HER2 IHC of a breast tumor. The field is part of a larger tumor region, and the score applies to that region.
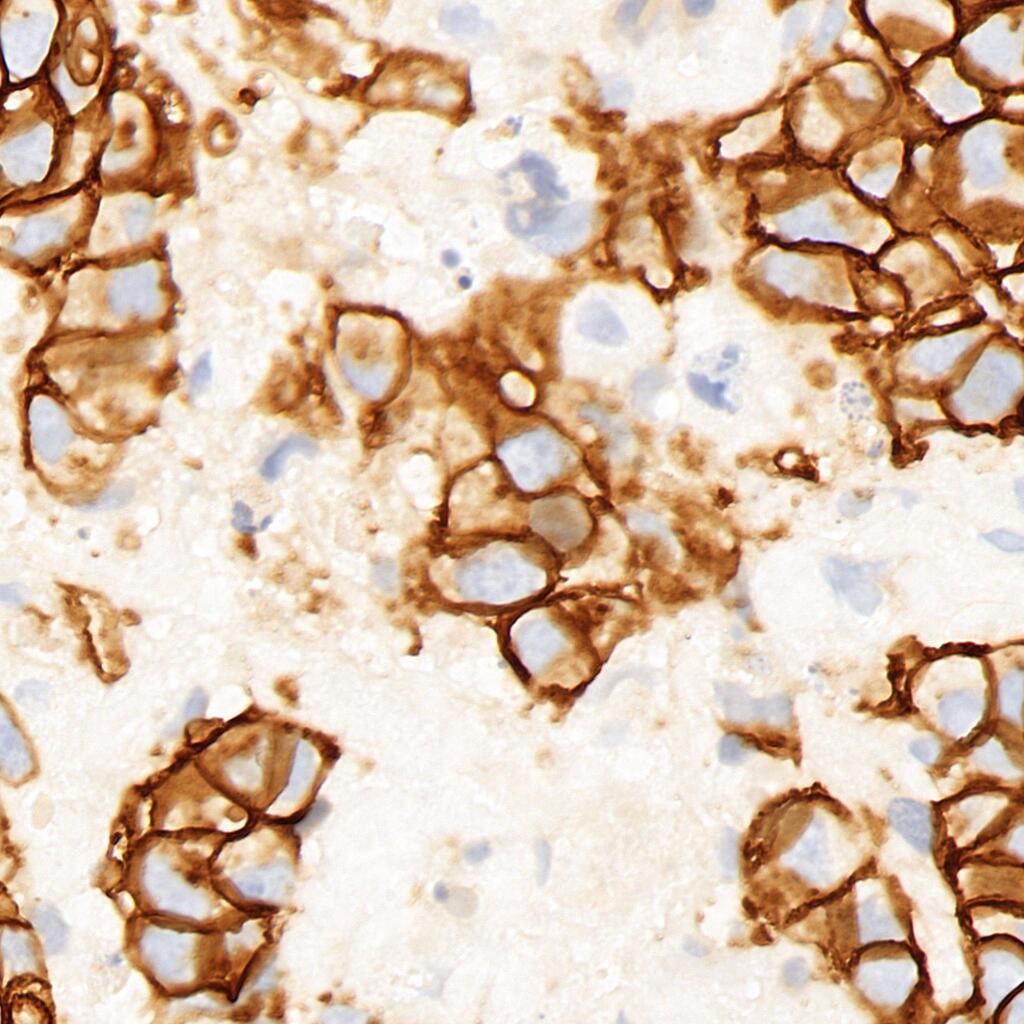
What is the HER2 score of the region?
Region's HER2 IHC score: 3+, positive. This score means strong, complete circumferential membrane staining in more than 10% of tumor cells.